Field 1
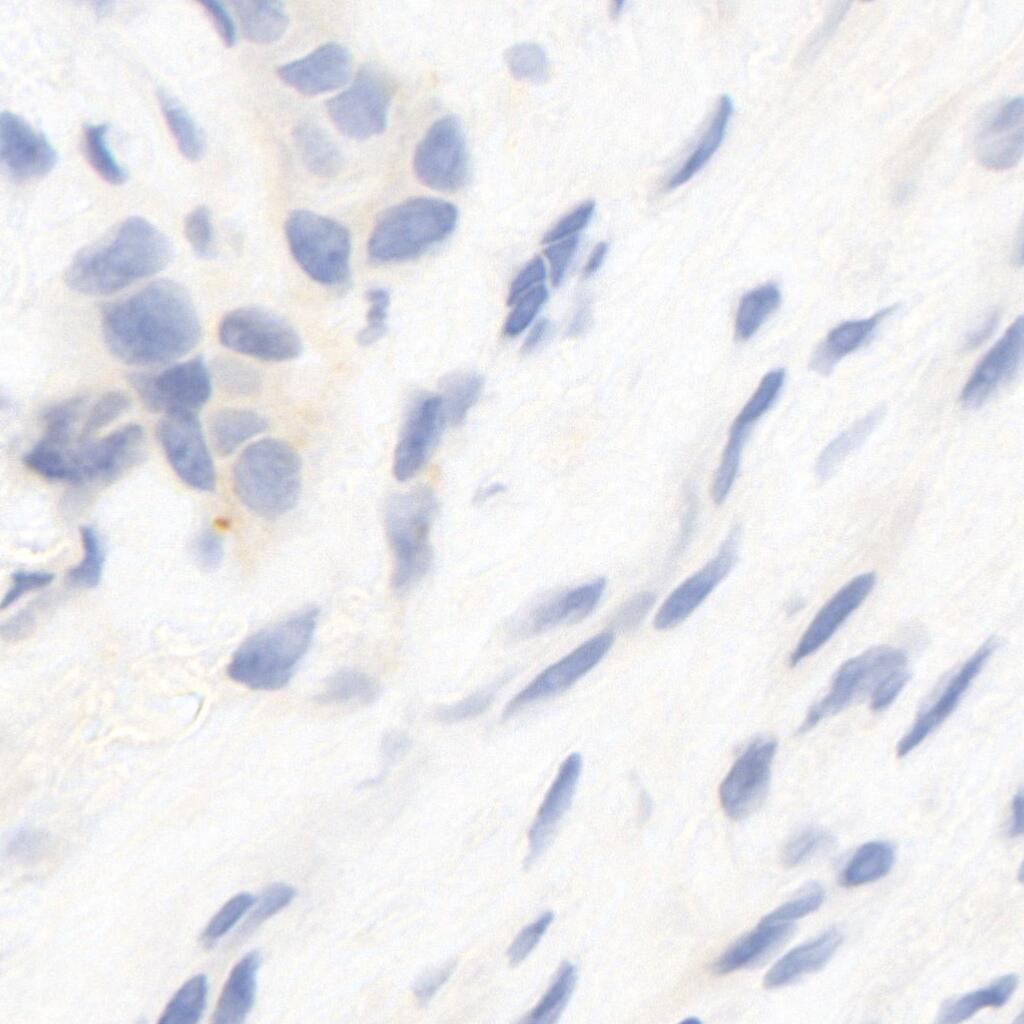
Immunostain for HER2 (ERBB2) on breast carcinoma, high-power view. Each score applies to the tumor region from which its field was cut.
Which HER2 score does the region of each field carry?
IHC score of the tumor region: 0, negative.
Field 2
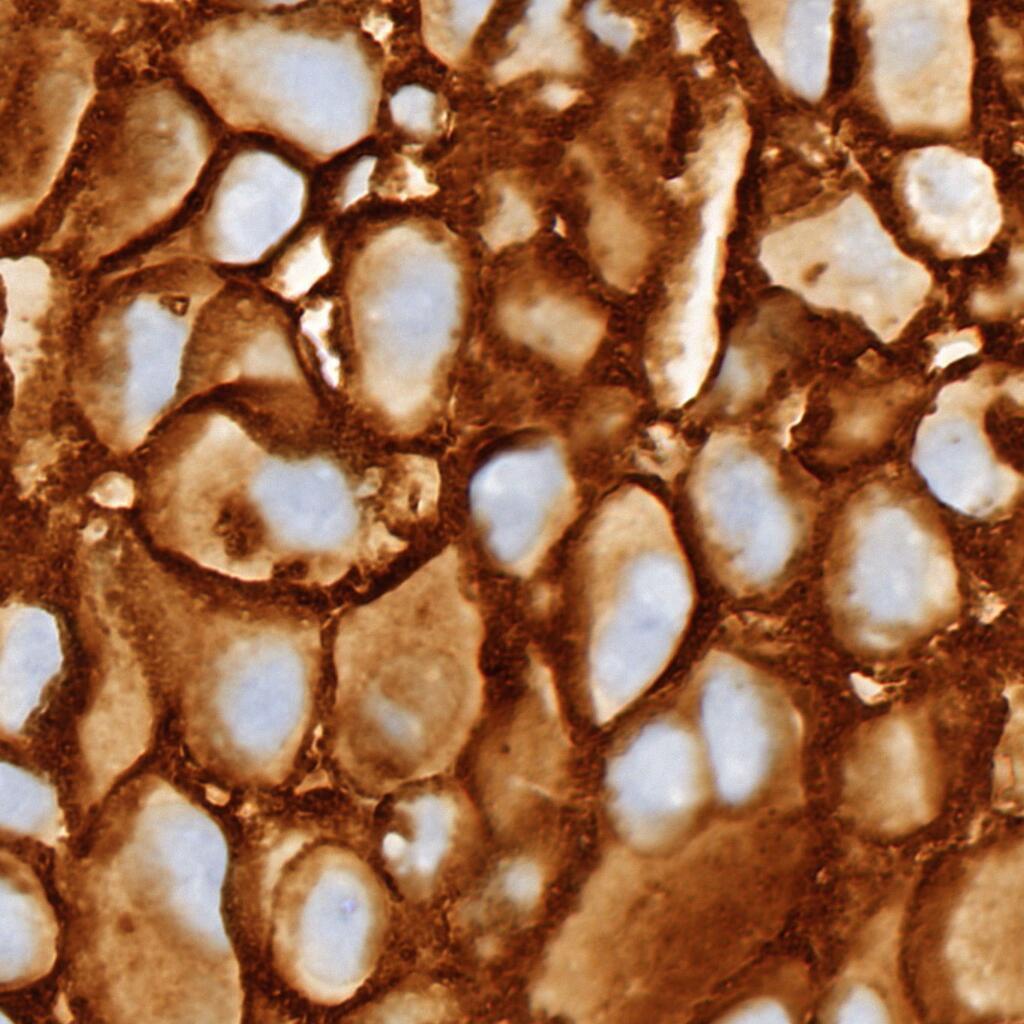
The region scores 3+, which is positive.